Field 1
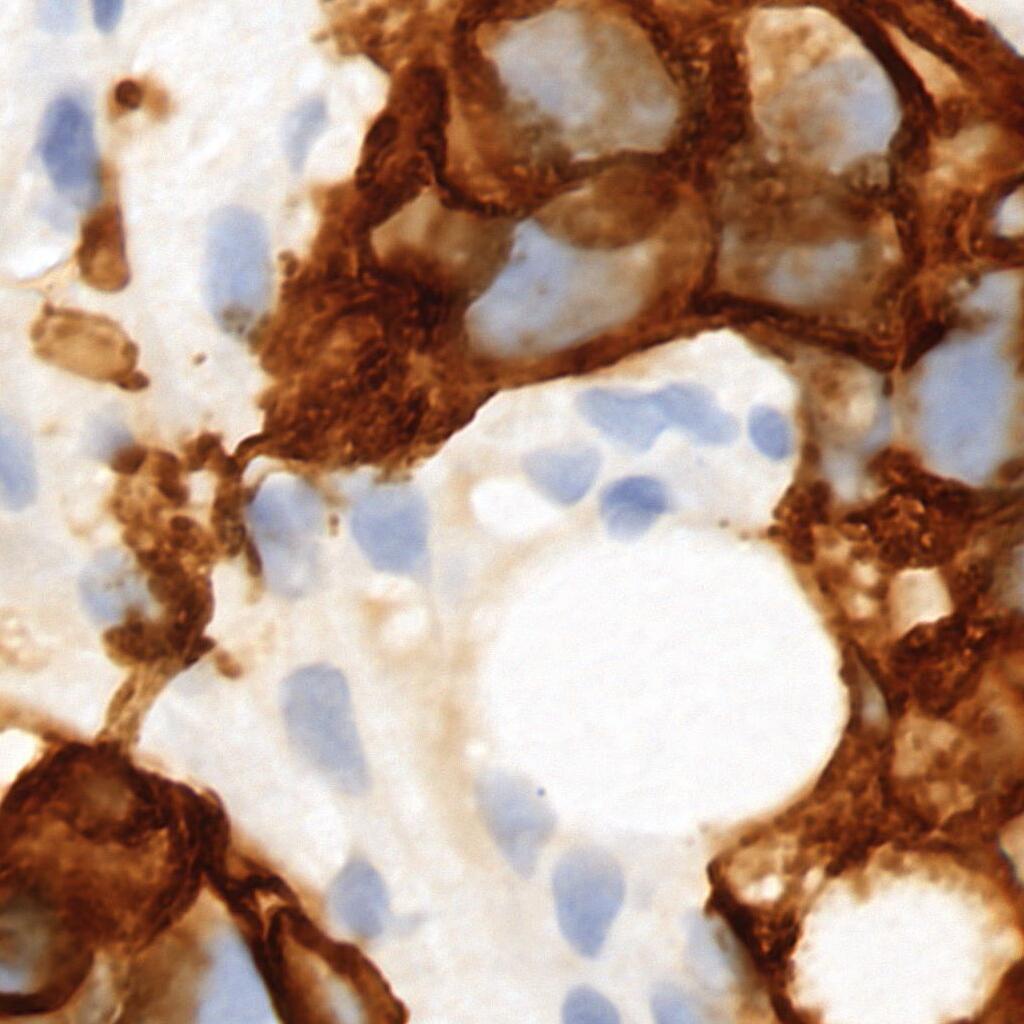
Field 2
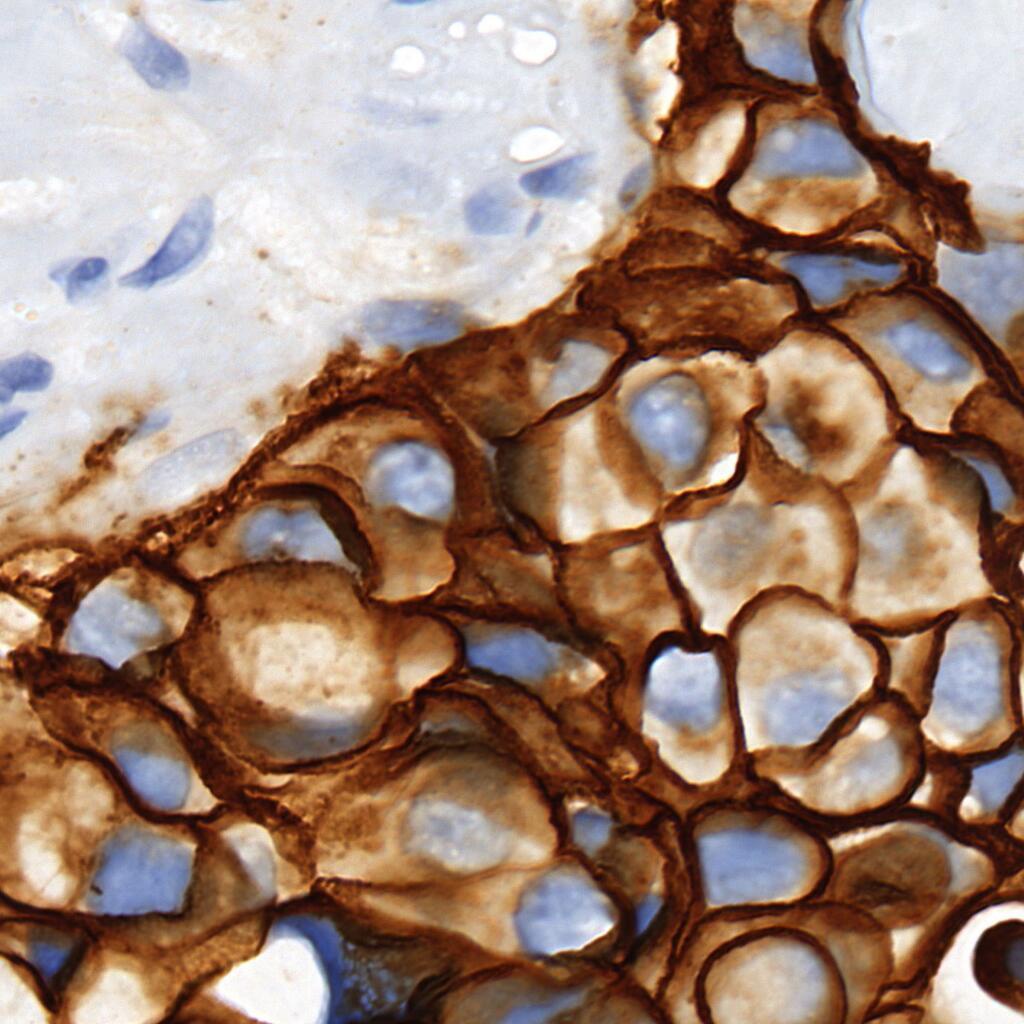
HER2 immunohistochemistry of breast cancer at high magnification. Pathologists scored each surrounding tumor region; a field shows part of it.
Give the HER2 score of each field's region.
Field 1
The region scores 3+, which is positive.
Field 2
The region is positive for HER2 by immunohistochemistry (score 3+).